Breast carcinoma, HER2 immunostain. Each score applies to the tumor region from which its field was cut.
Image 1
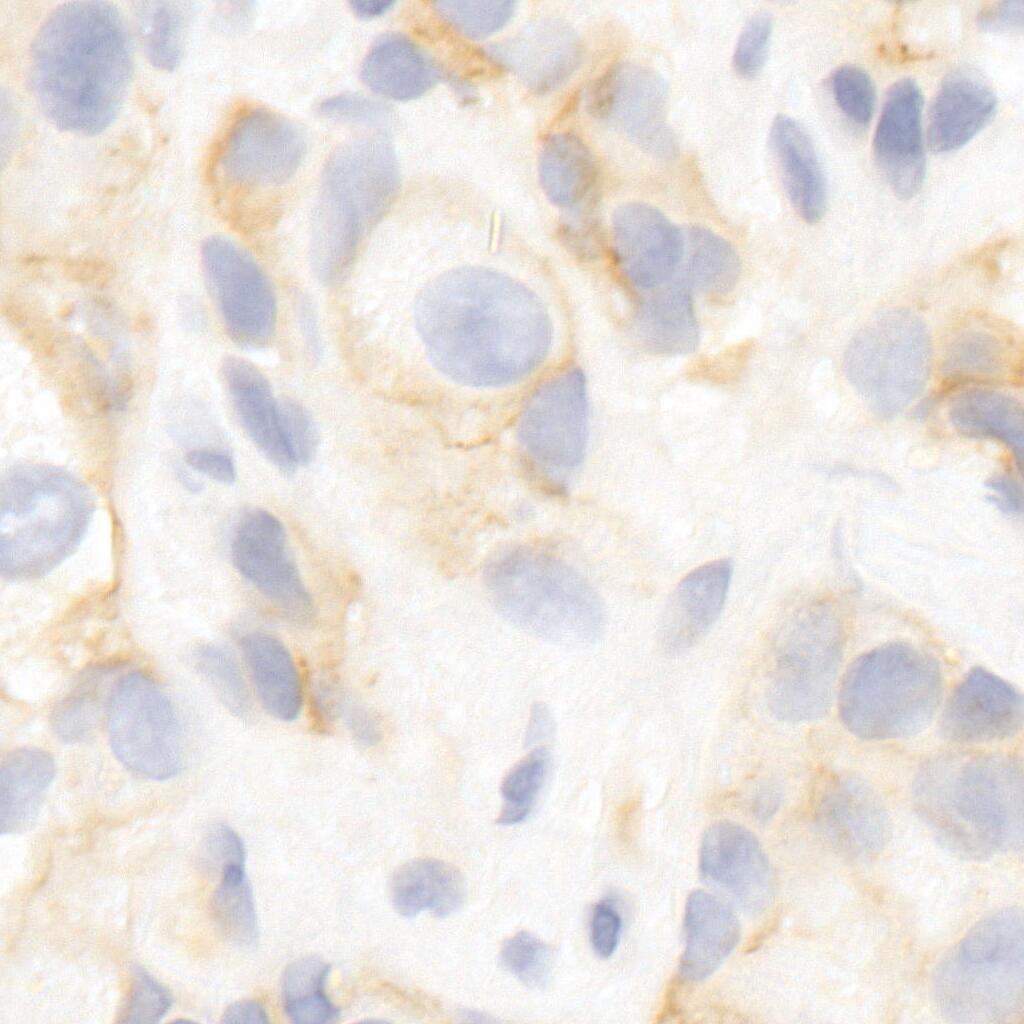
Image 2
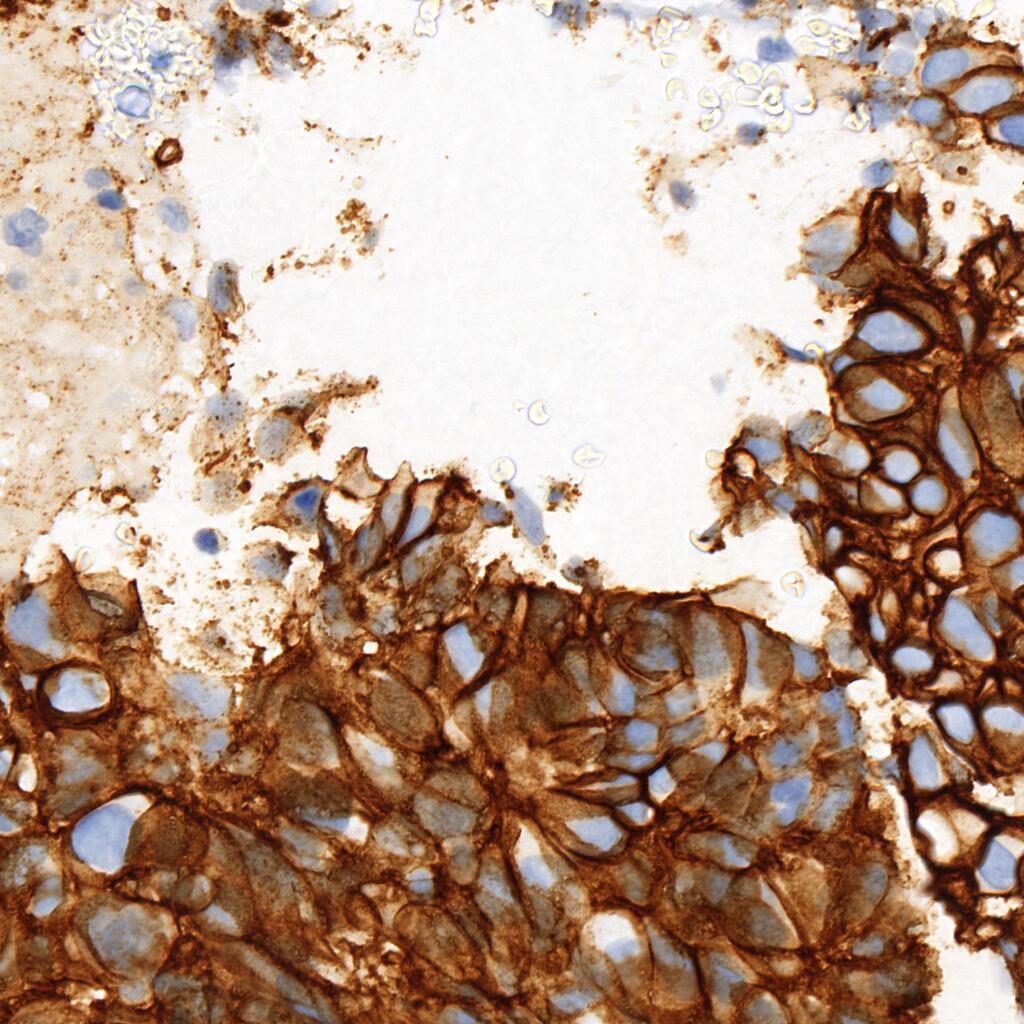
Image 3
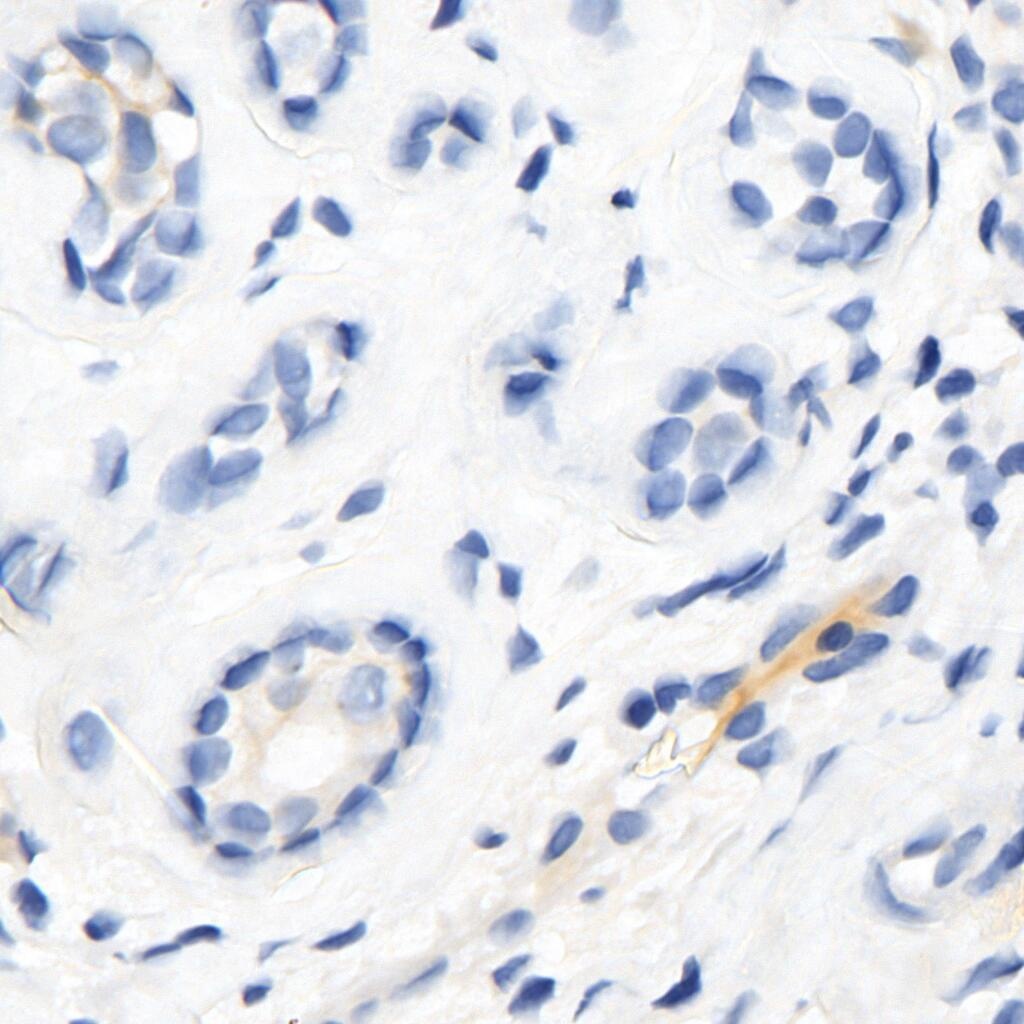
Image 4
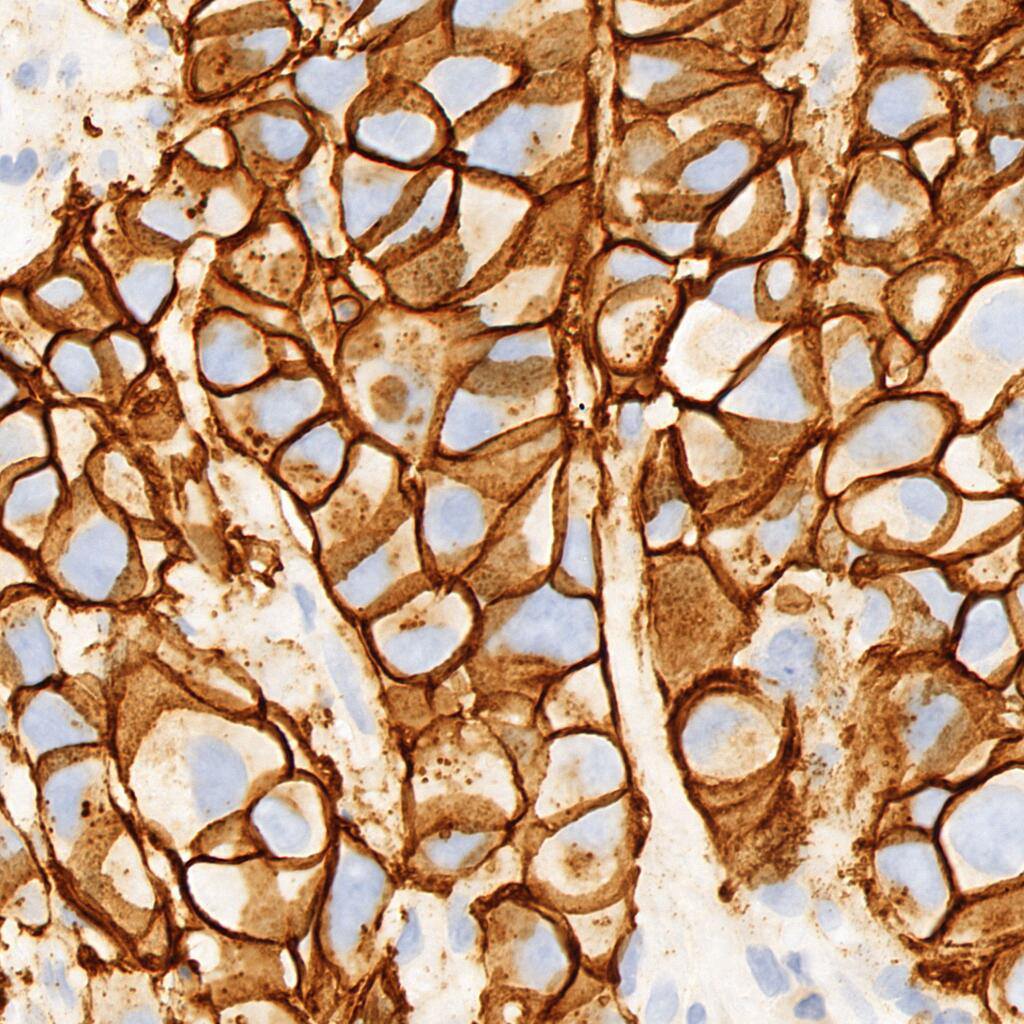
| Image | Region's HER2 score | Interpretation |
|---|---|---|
| 1 | 1+ | negative |
| 2 | 3+ | positive |
| 3 | 0 | negative |
| 4 | 3+ | positive |